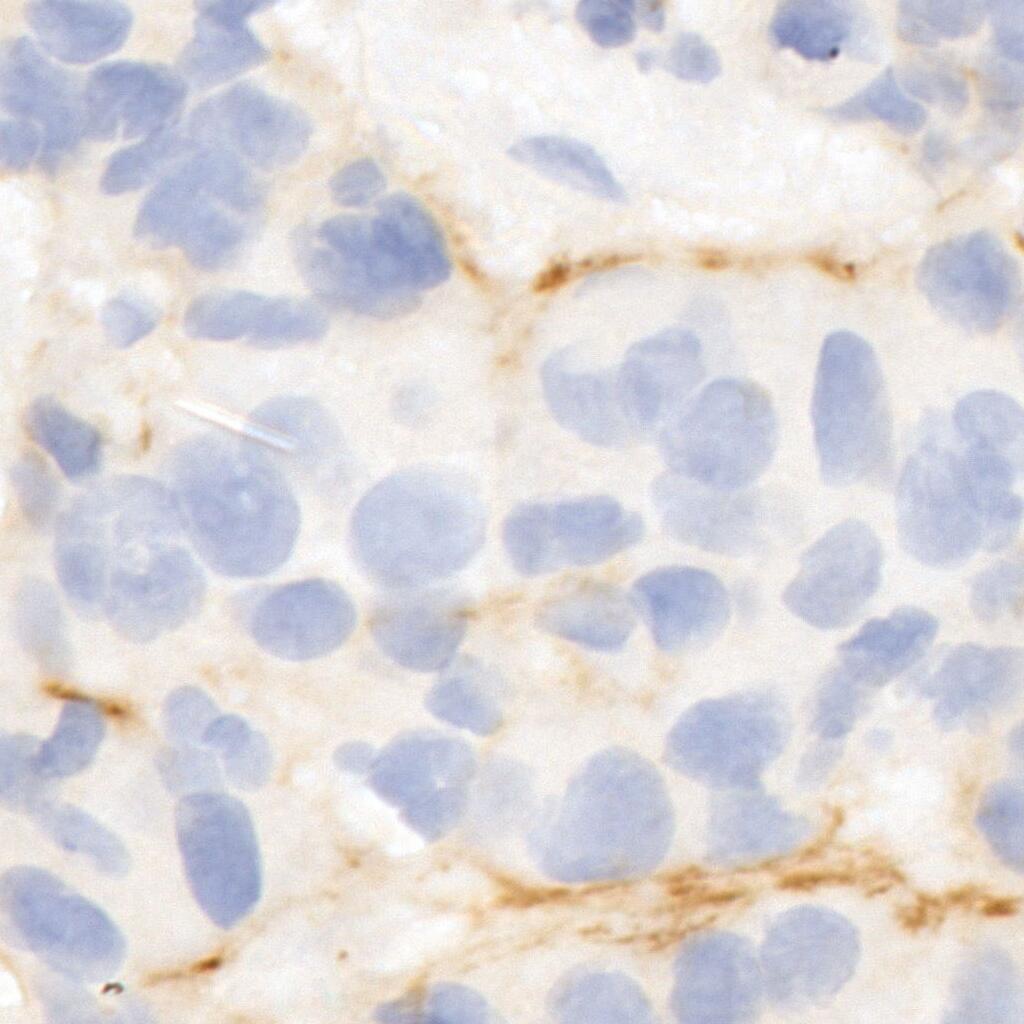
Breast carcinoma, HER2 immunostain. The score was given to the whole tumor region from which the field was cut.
IHC score of the tumor region: 1+
Interpretation: negative